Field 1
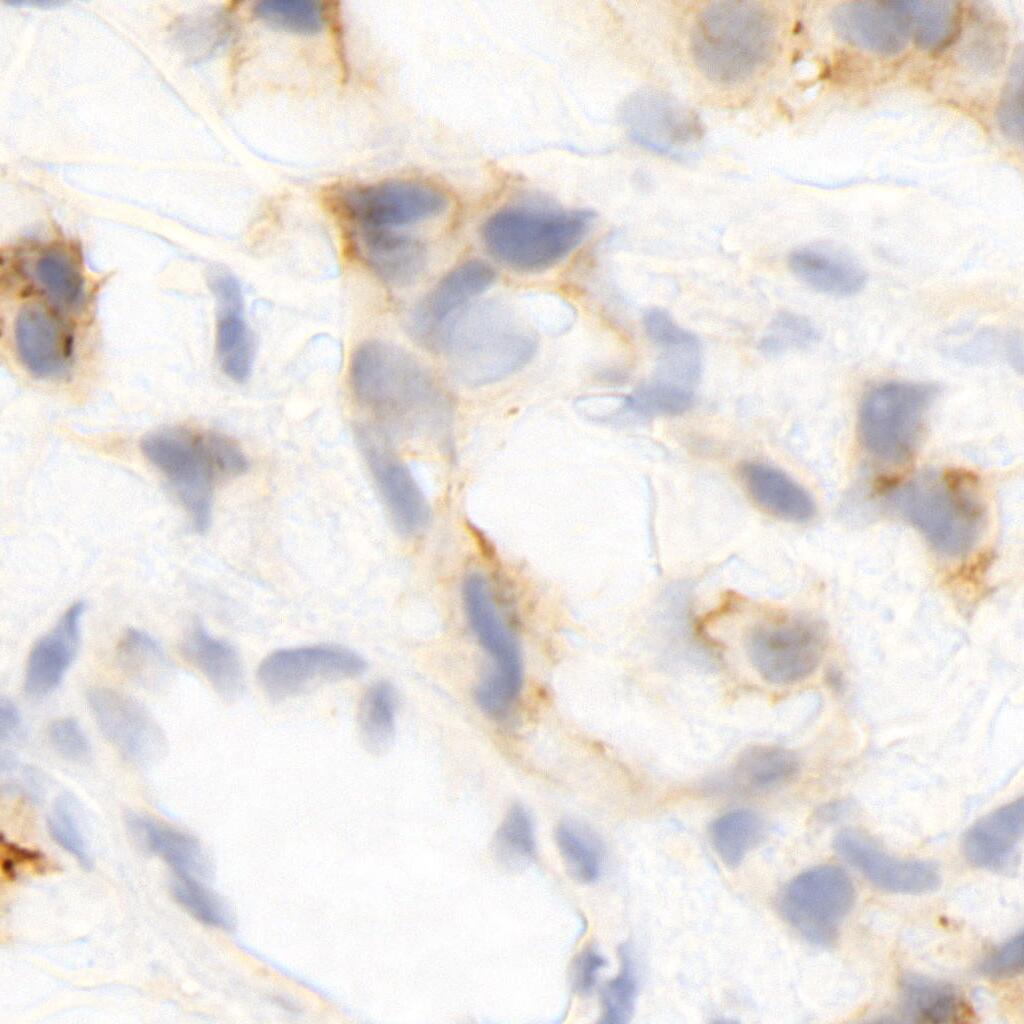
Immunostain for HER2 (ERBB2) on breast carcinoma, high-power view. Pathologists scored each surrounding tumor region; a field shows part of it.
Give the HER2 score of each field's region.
IHC score of the tumor region: 1+ (negative). One field does not decide a patient's score, which is read over all tumor cells in the specimen.
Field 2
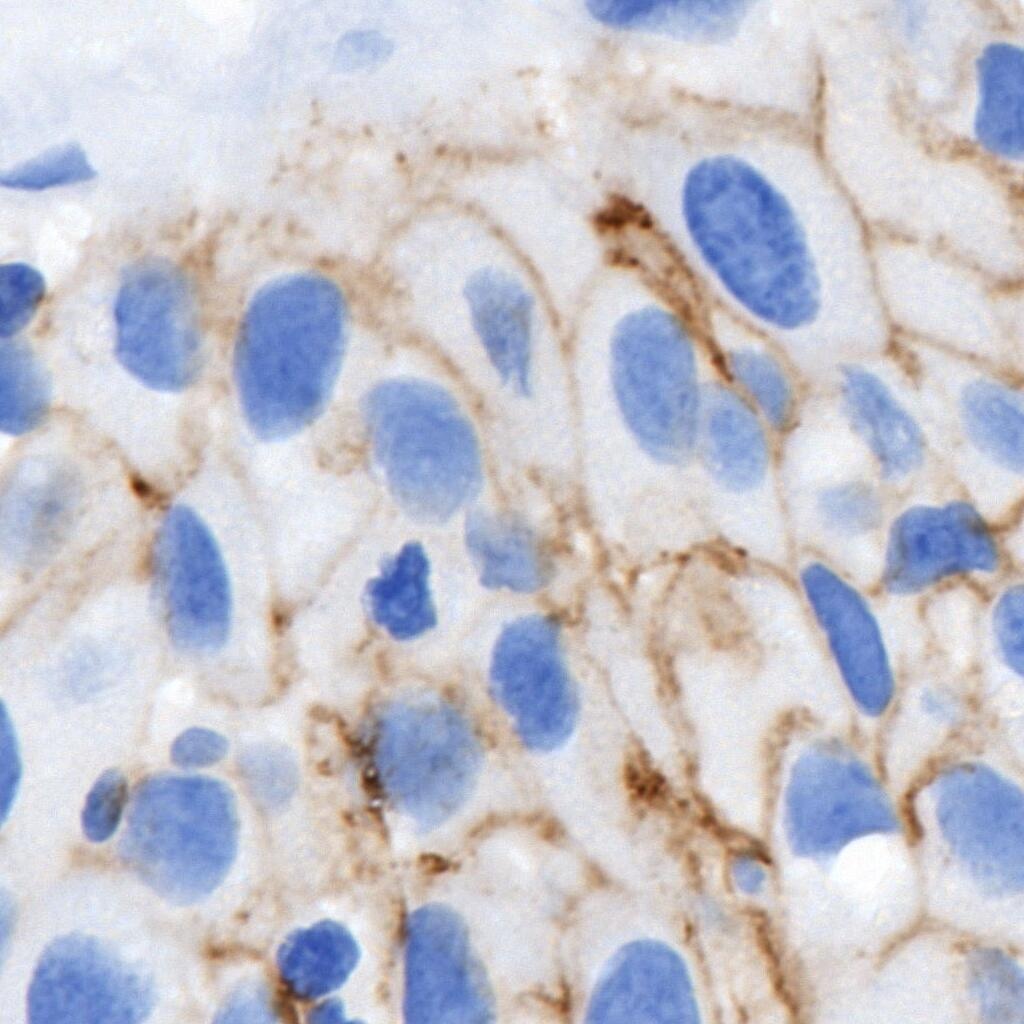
The region is equivocal for HER2 by immunohistochemistry (score 2+).